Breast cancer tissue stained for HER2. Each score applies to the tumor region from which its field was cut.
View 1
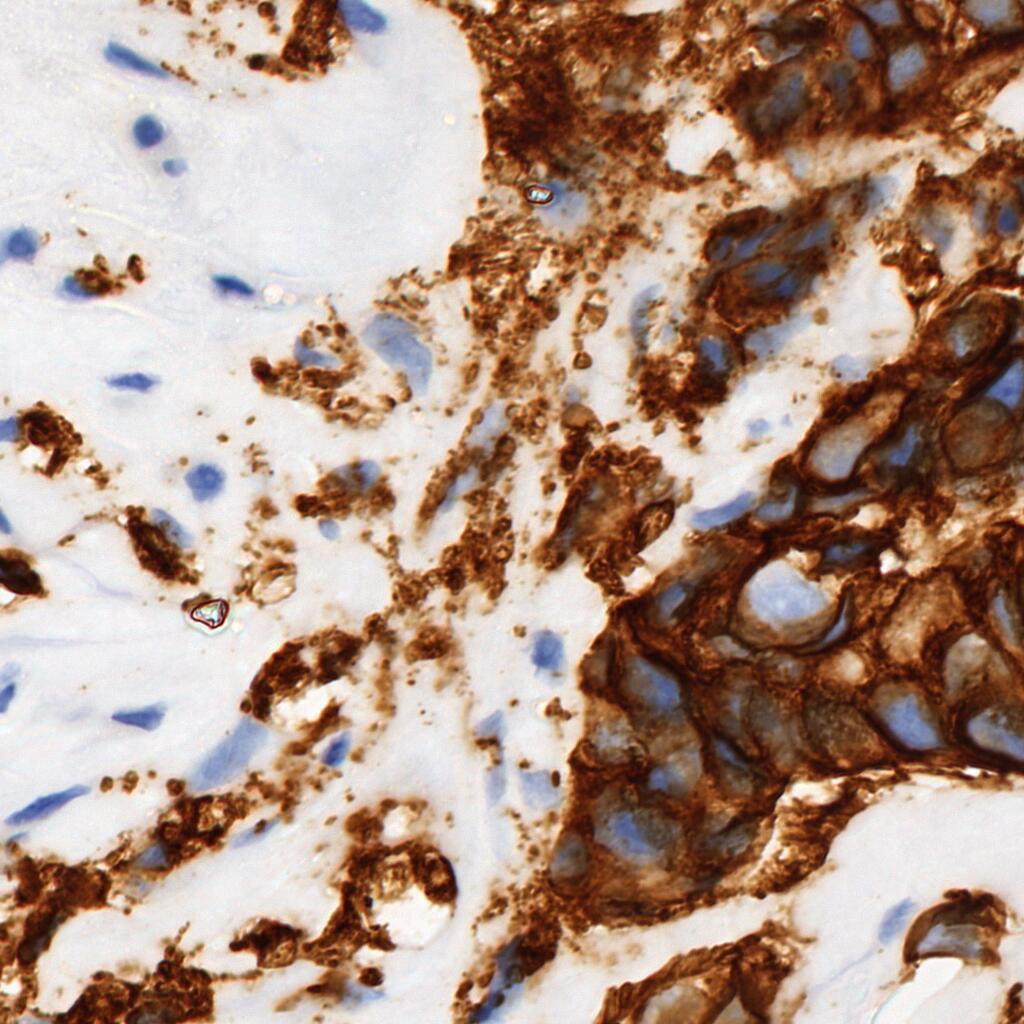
{"region_her2_score": "3+", "interpretation": "positive"}
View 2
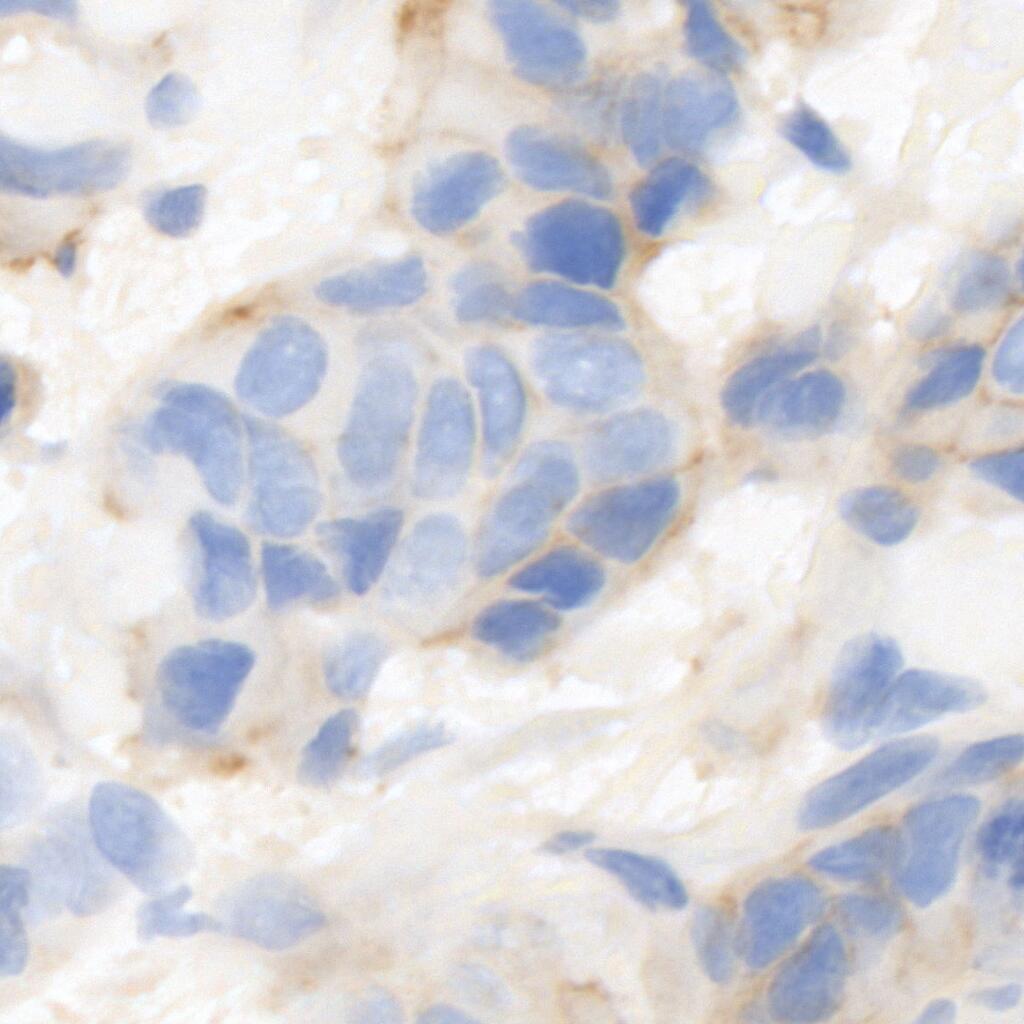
{"region_her2_score": "1+", "interpretation": "negative"}
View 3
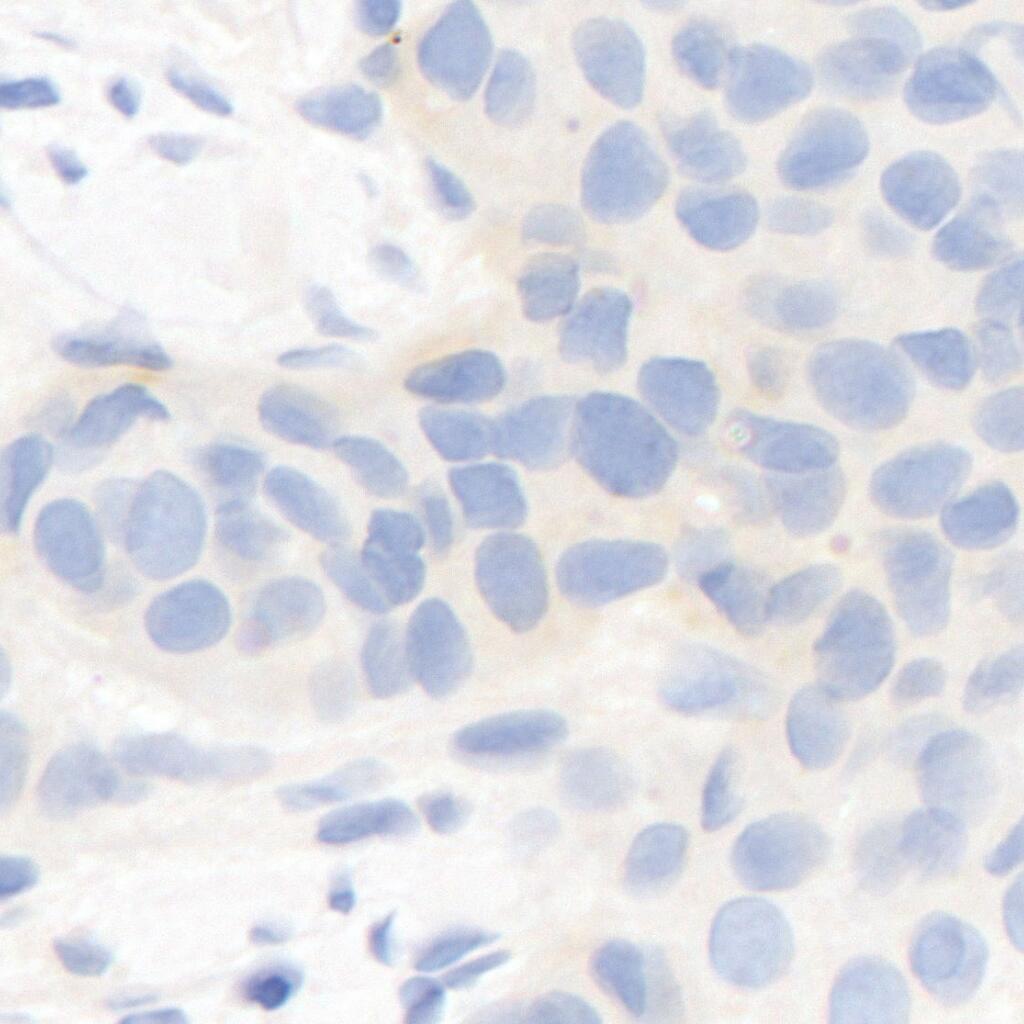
{"region_her2_ihc_score": "0", "interpretation": "negative"}